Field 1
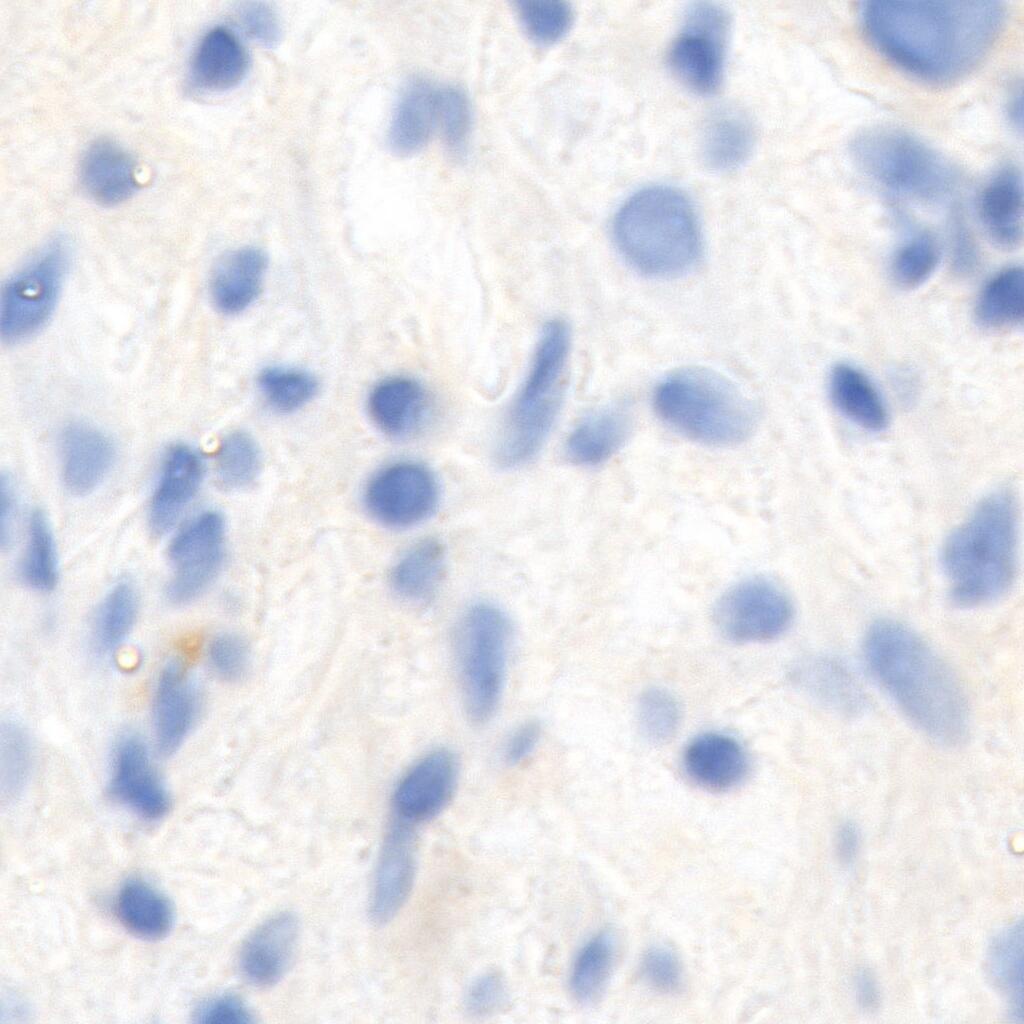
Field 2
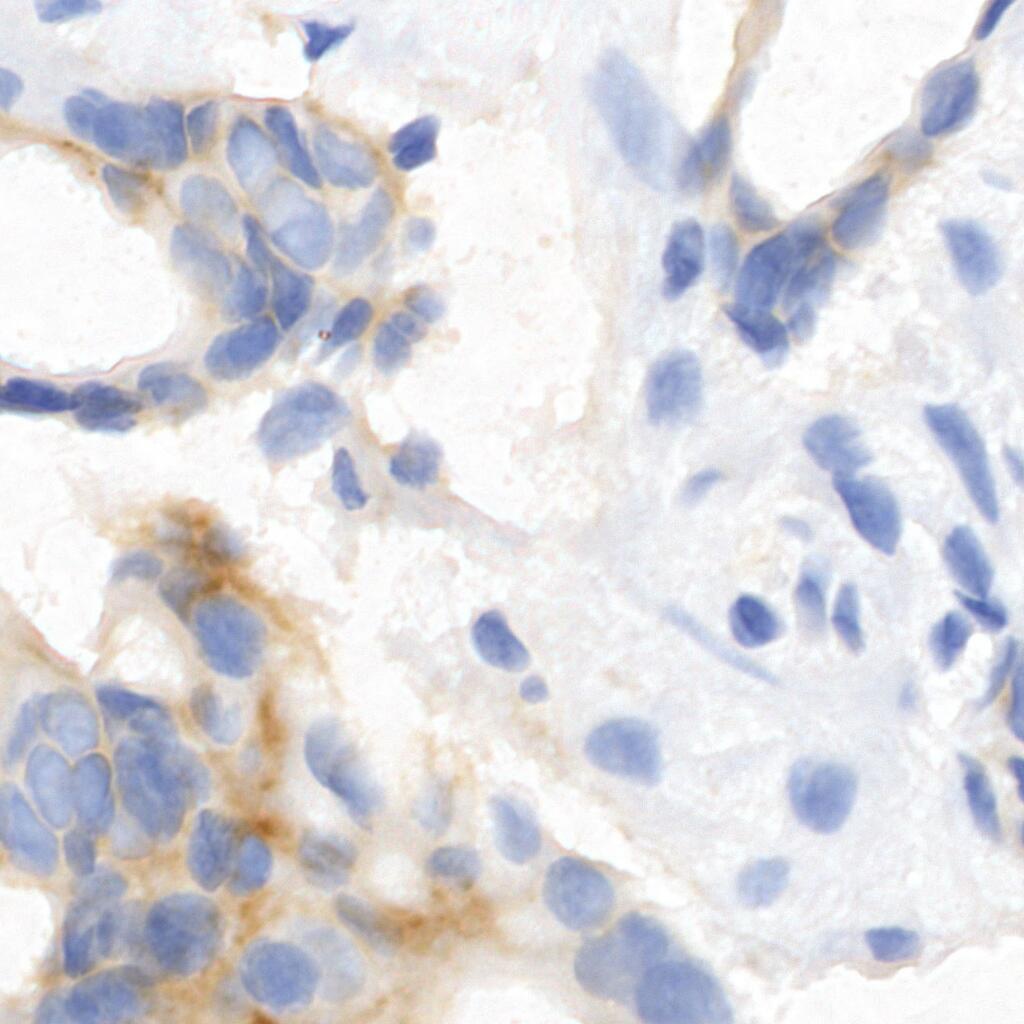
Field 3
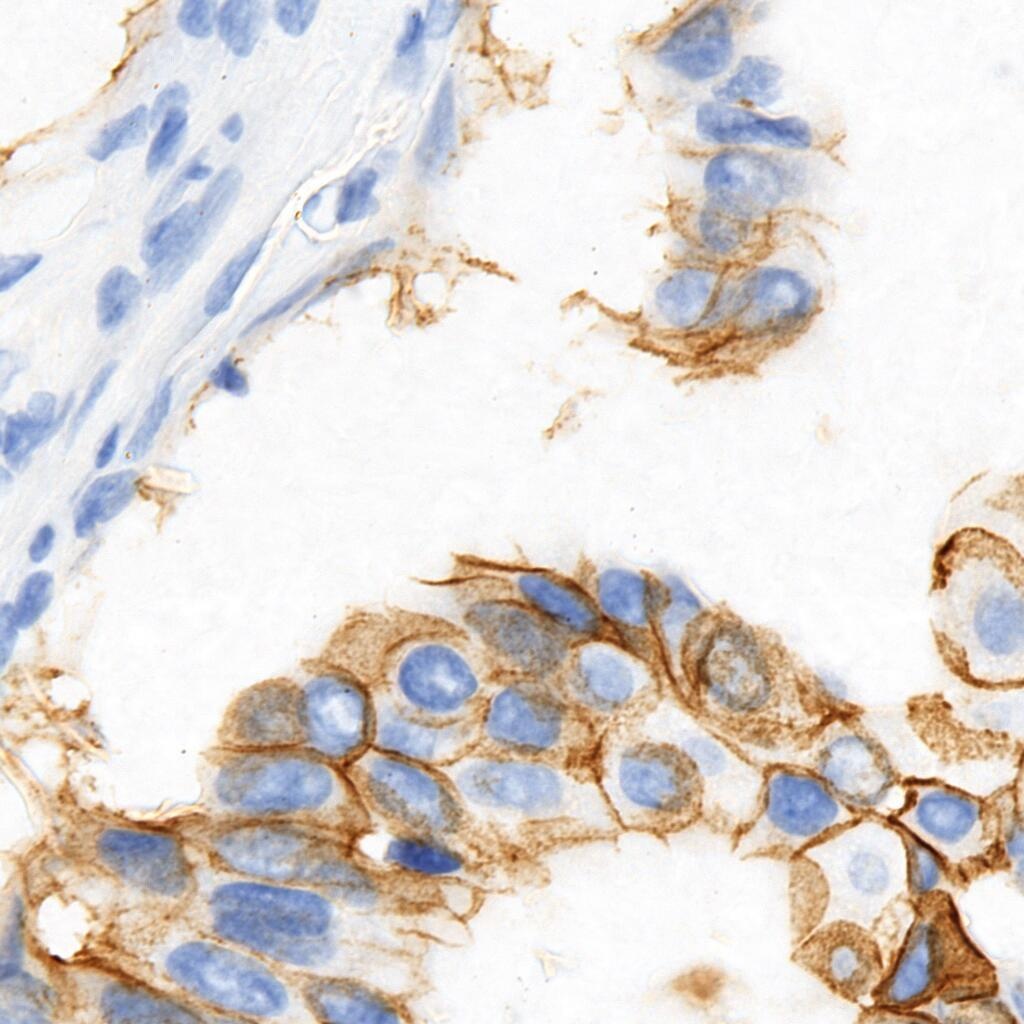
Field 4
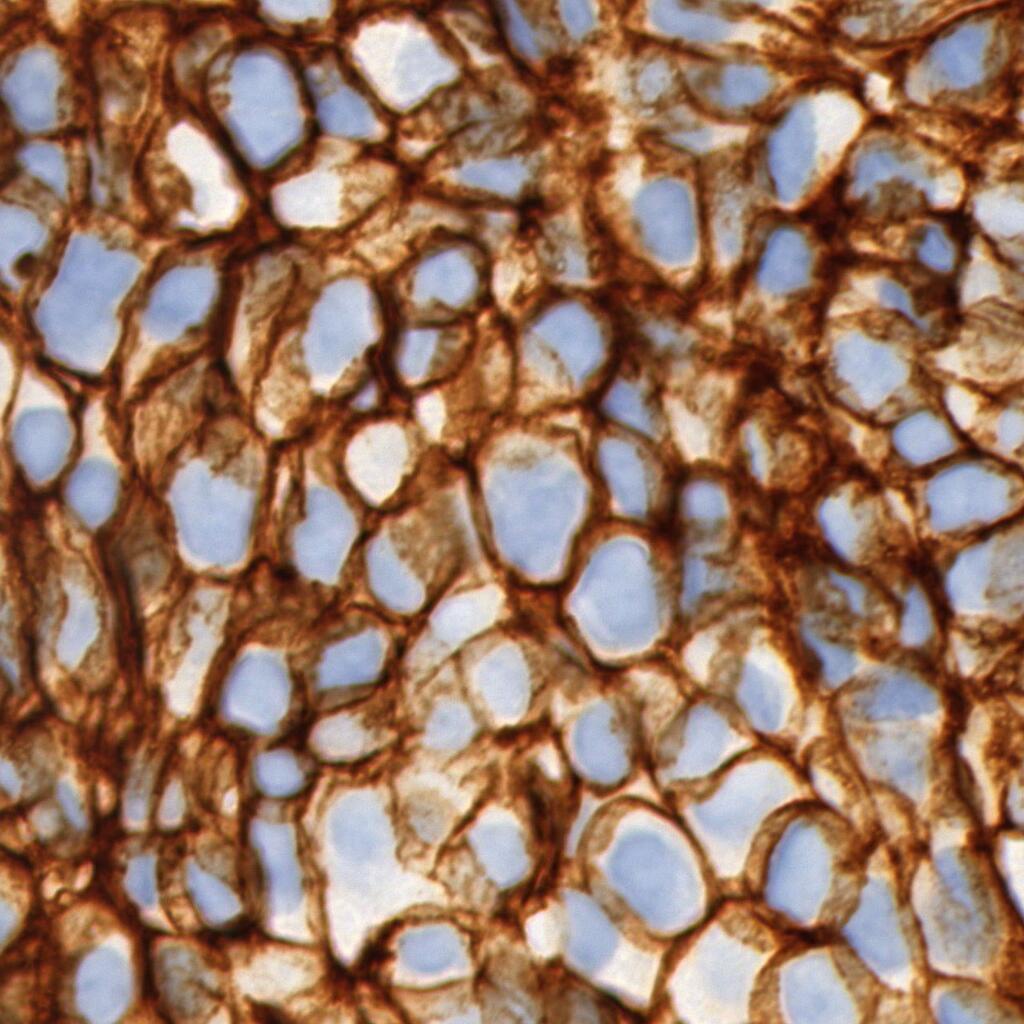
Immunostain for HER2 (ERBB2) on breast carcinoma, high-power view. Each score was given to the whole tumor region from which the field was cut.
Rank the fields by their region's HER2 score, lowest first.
Field 1 (0), Field 2 (1+), Field 3 (2+), Field 4 (3+).
Field 1: negative.
Field 2: negative.
Field 3: equivocal.
Field 4: positive.